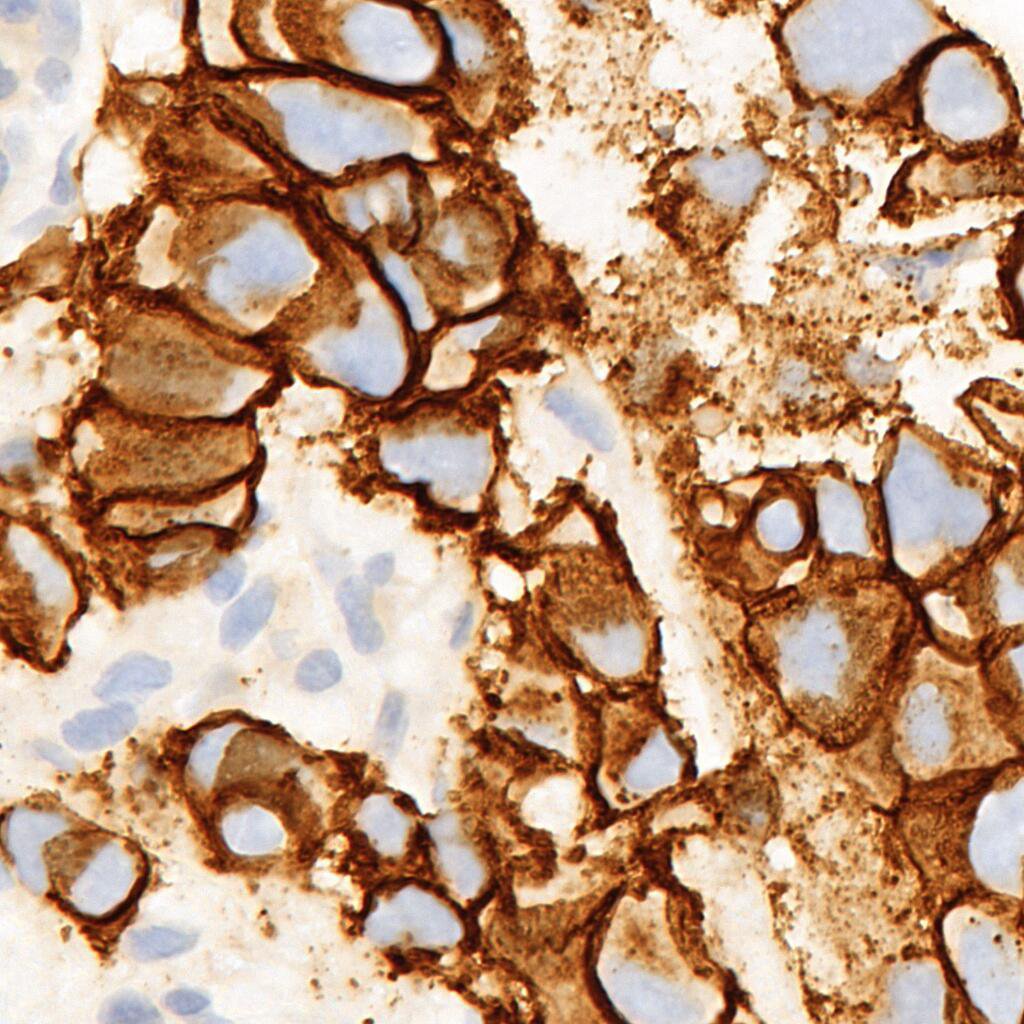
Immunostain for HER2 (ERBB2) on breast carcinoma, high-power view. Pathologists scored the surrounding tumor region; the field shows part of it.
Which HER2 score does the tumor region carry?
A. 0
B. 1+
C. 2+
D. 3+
D. 3+